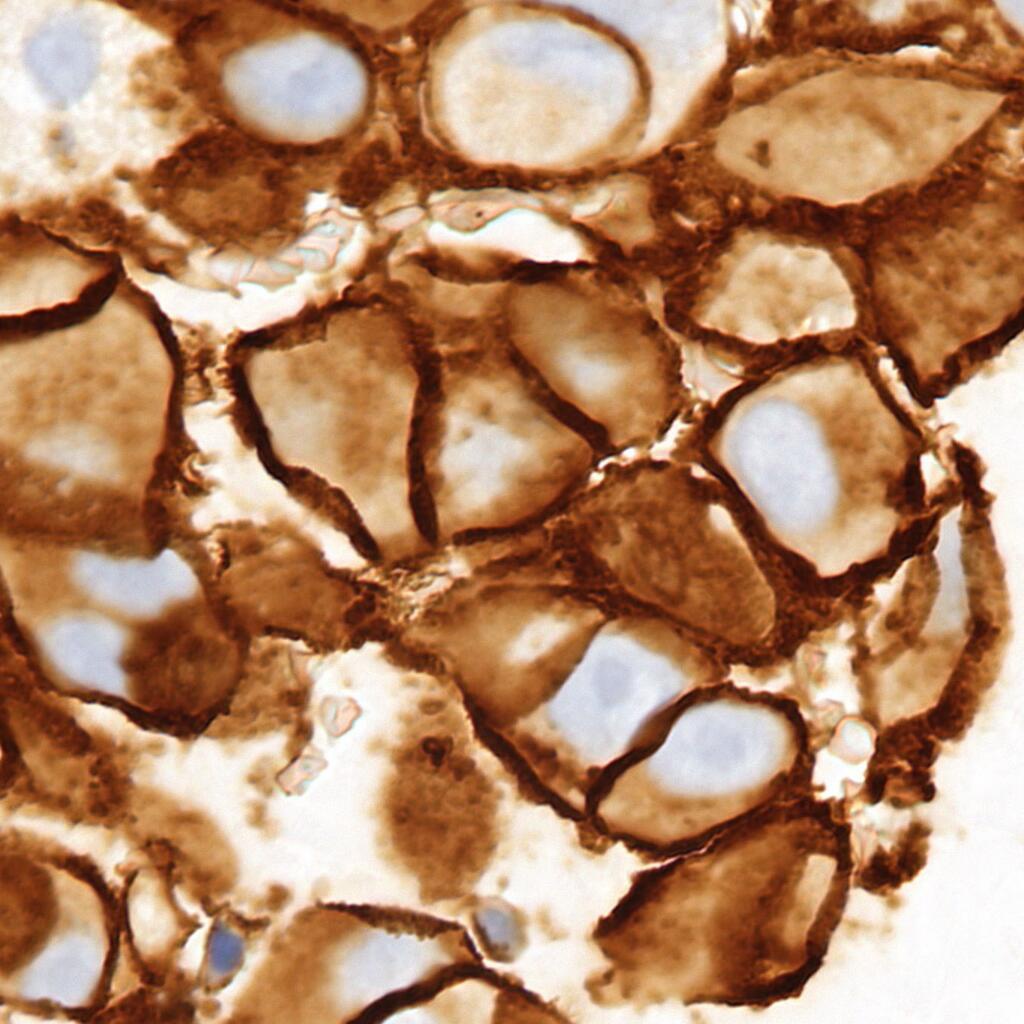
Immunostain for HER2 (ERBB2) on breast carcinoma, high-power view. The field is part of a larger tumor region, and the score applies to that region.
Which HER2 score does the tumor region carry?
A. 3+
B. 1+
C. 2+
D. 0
A. 3+